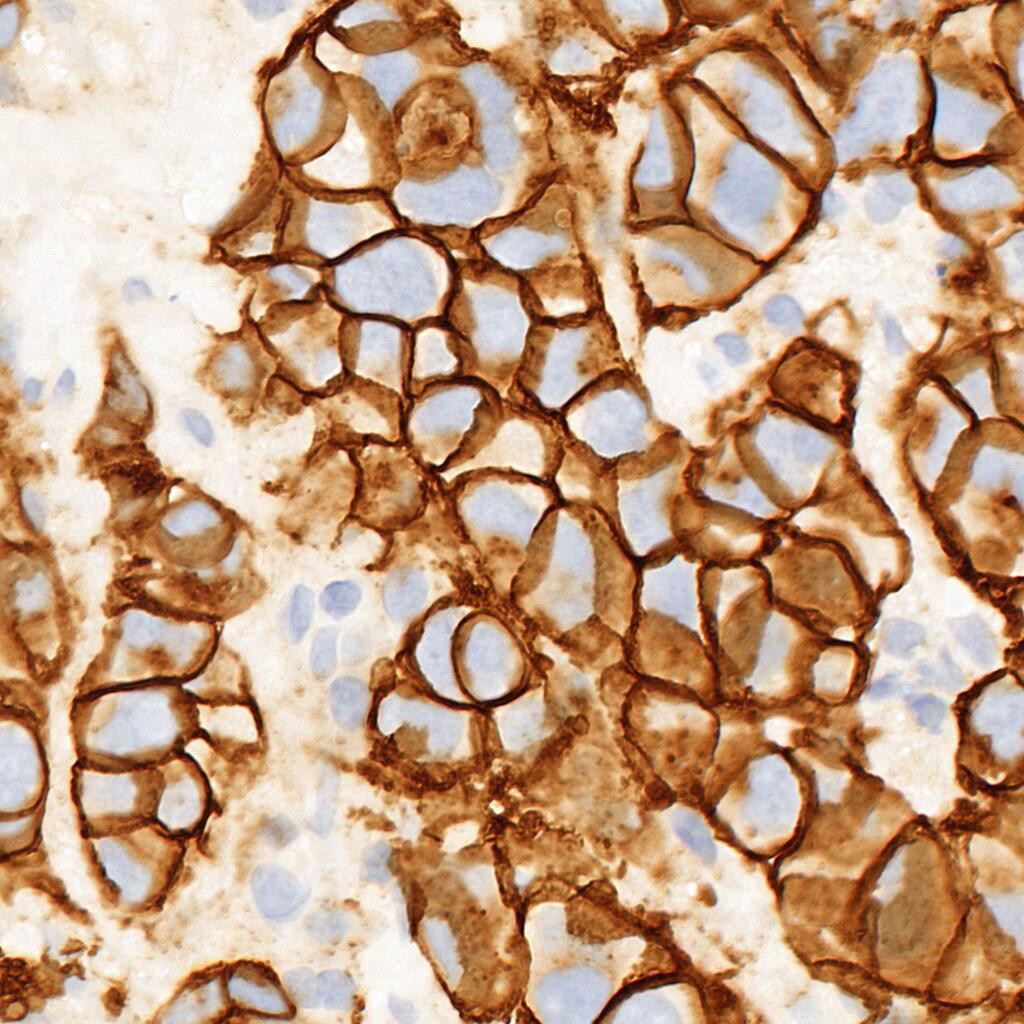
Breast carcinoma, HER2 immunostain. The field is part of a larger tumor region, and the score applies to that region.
The region scores 3+, a score defined as intense, complete circumferential membrane staining in over 10% of tumor cells. The result is positive.